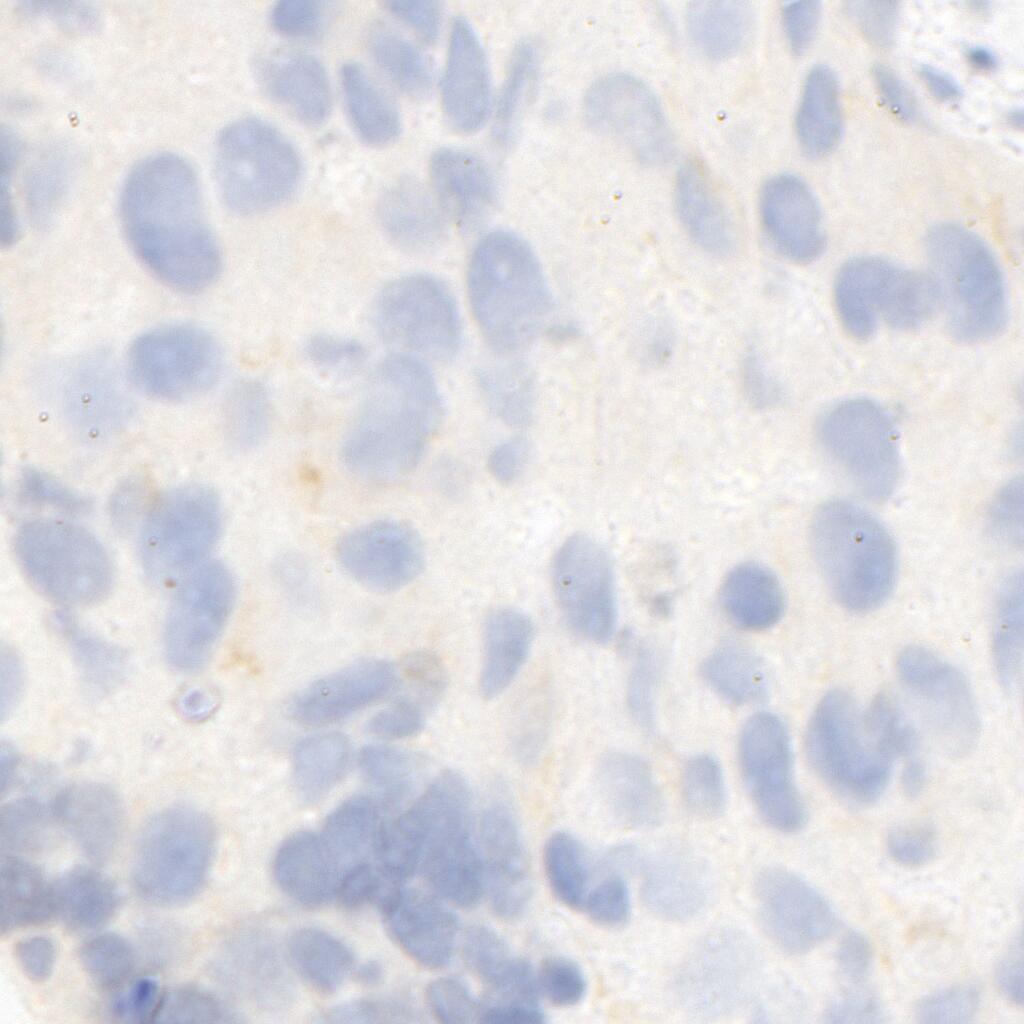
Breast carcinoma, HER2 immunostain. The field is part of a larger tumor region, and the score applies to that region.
IHC score of the tumor region: 0
Interpretation: negative